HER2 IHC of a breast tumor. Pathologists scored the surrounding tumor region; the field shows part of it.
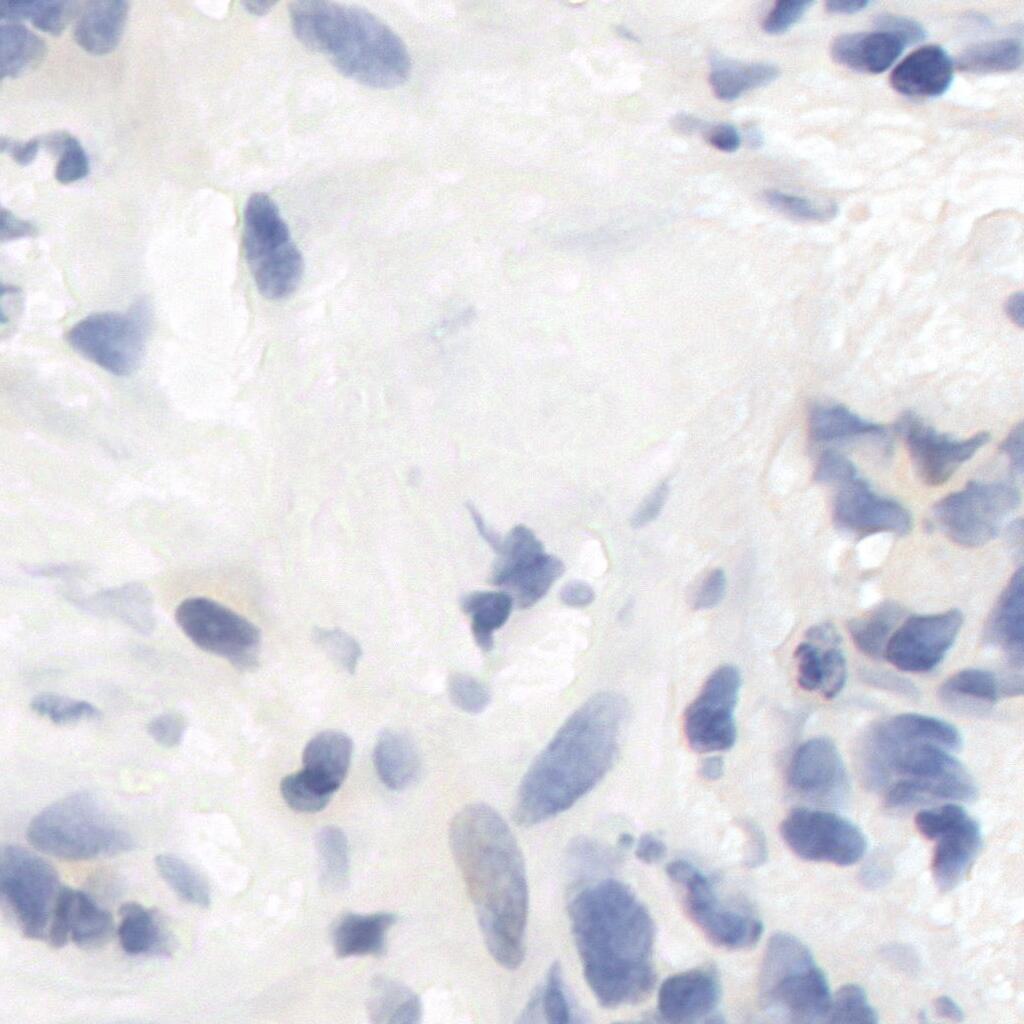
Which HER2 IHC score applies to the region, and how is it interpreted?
The region scores 0, which is negative.